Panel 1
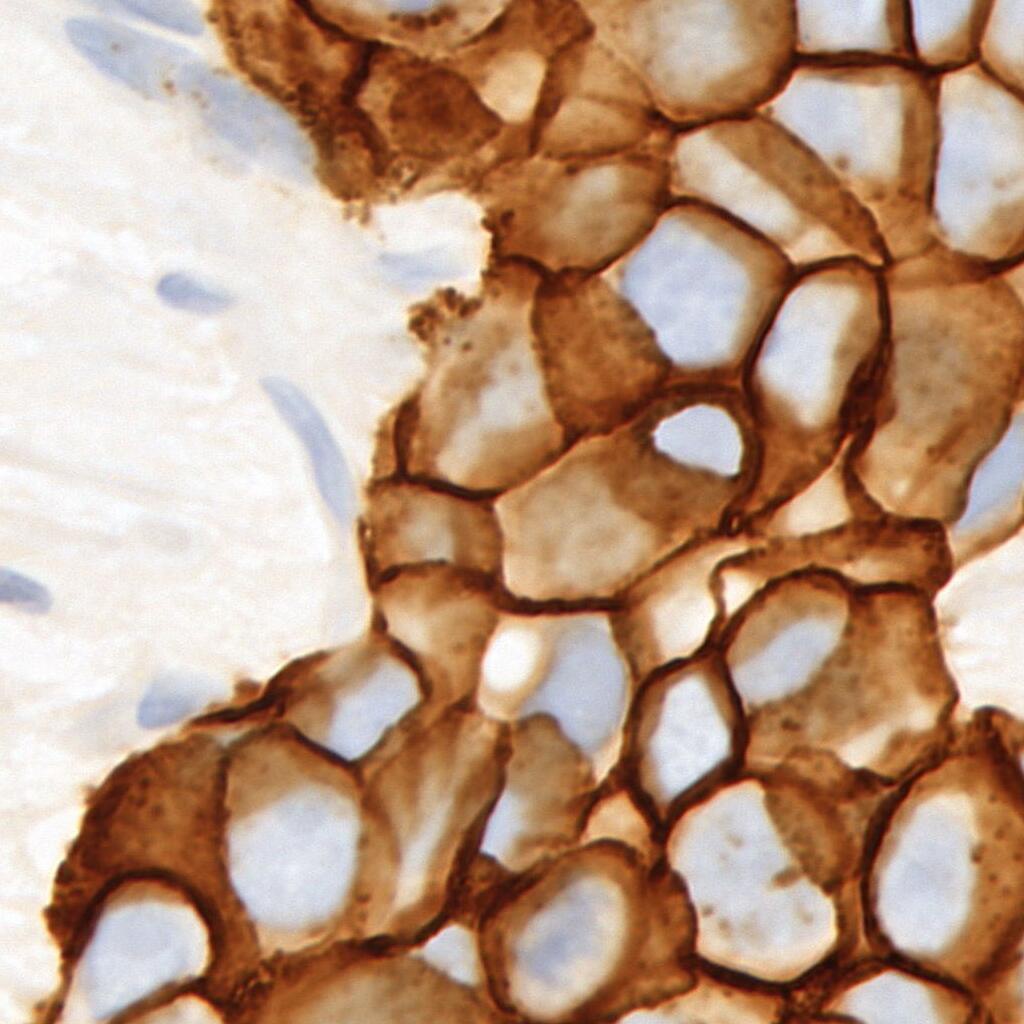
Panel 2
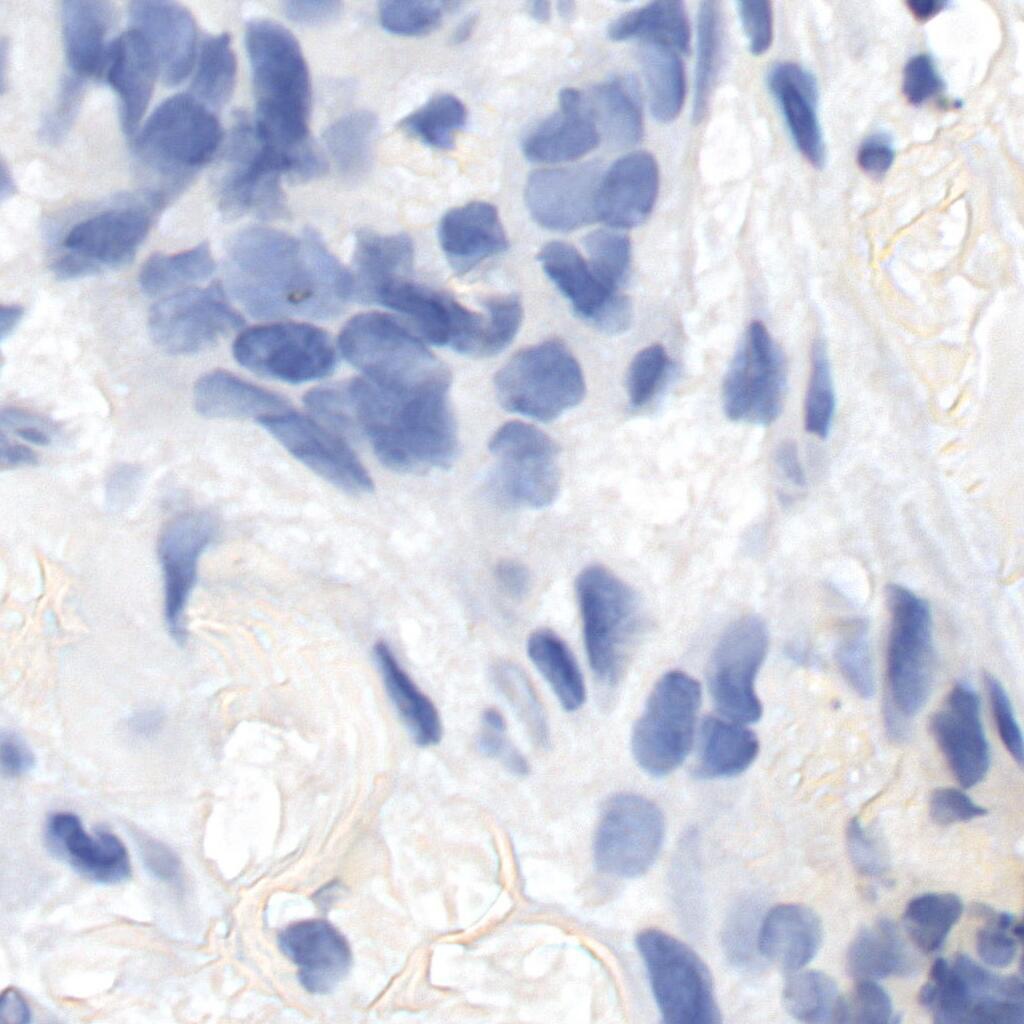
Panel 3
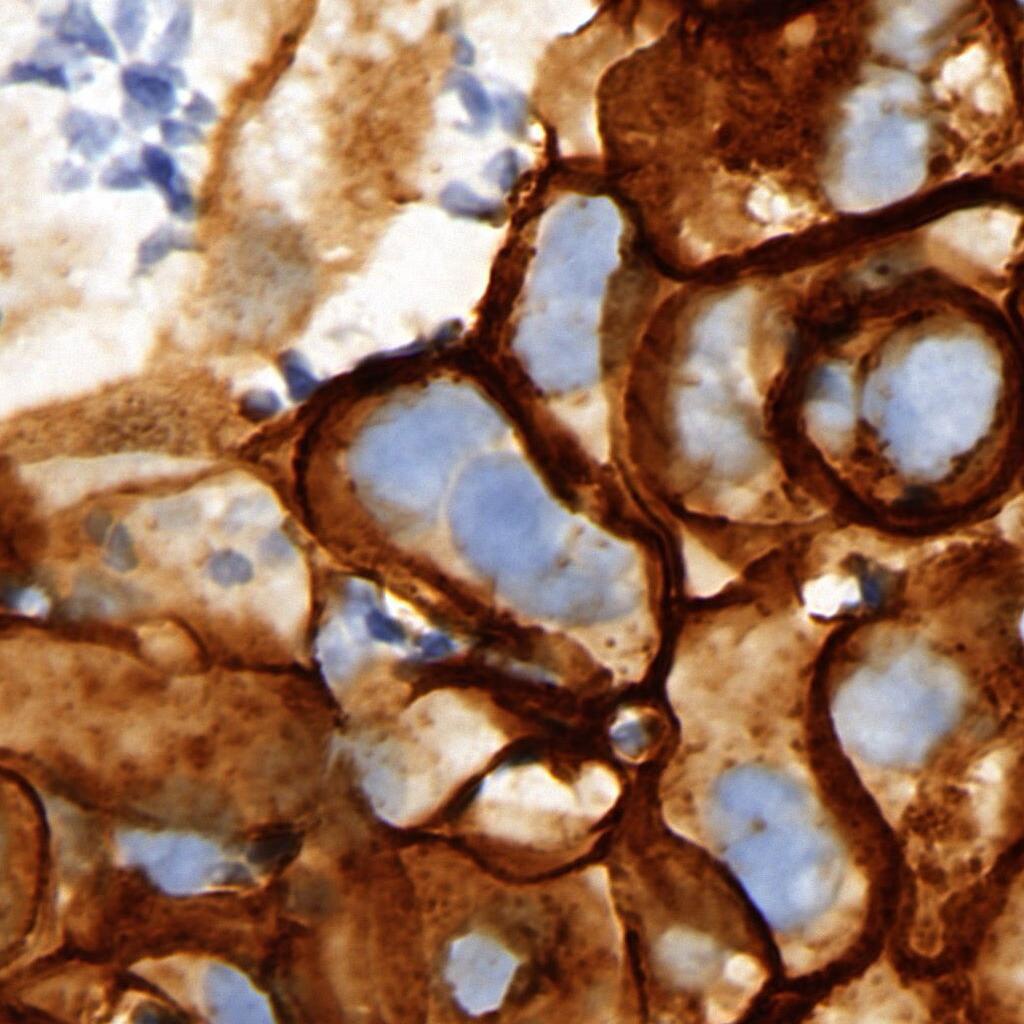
HER2 immunohistochemistry of breast cancer at high magnification.
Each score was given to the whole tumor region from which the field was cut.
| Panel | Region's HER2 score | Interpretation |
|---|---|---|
| 1 | 3+ | positive |
| 2 | 0 | negative |
| 3 | 3+ | positive |